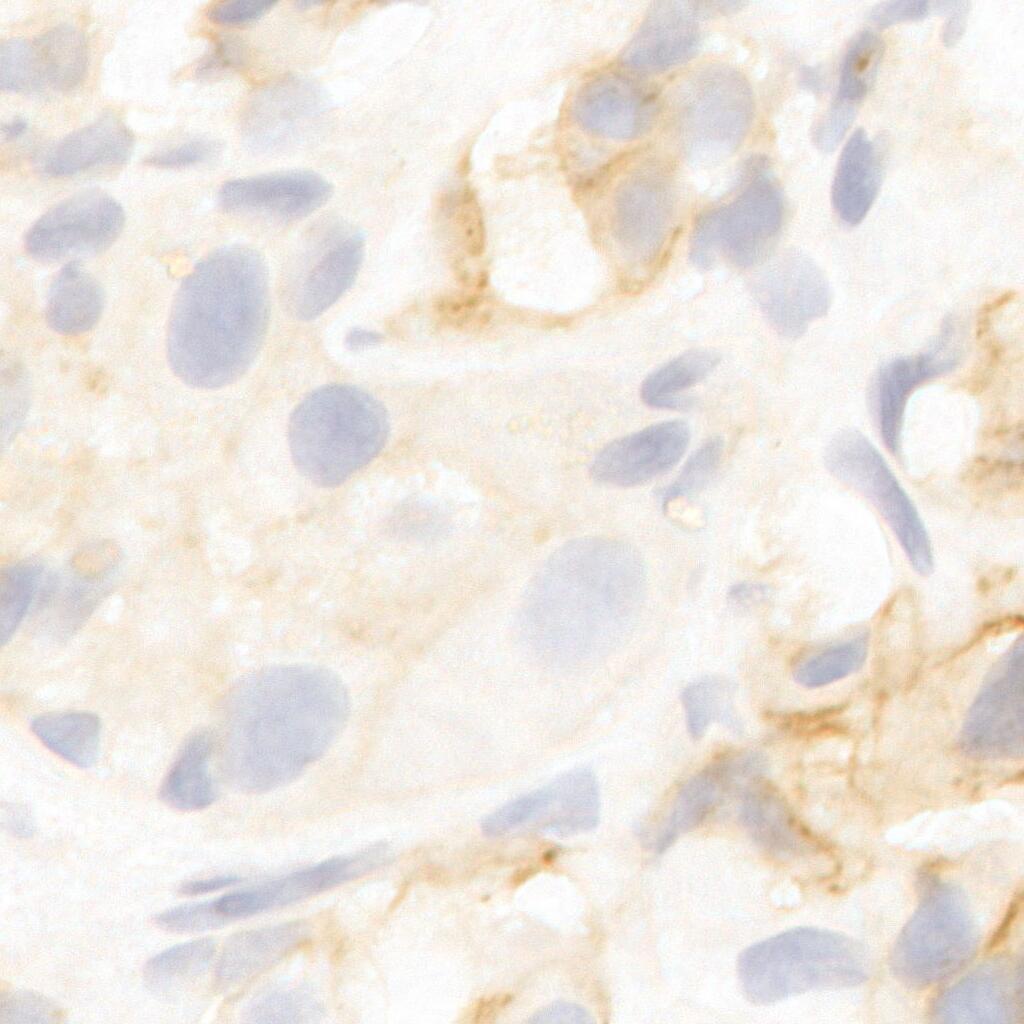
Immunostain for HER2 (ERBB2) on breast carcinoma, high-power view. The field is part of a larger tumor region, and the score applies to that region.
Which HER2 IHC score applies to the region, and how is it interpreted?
The region scores 1+, which is negative.